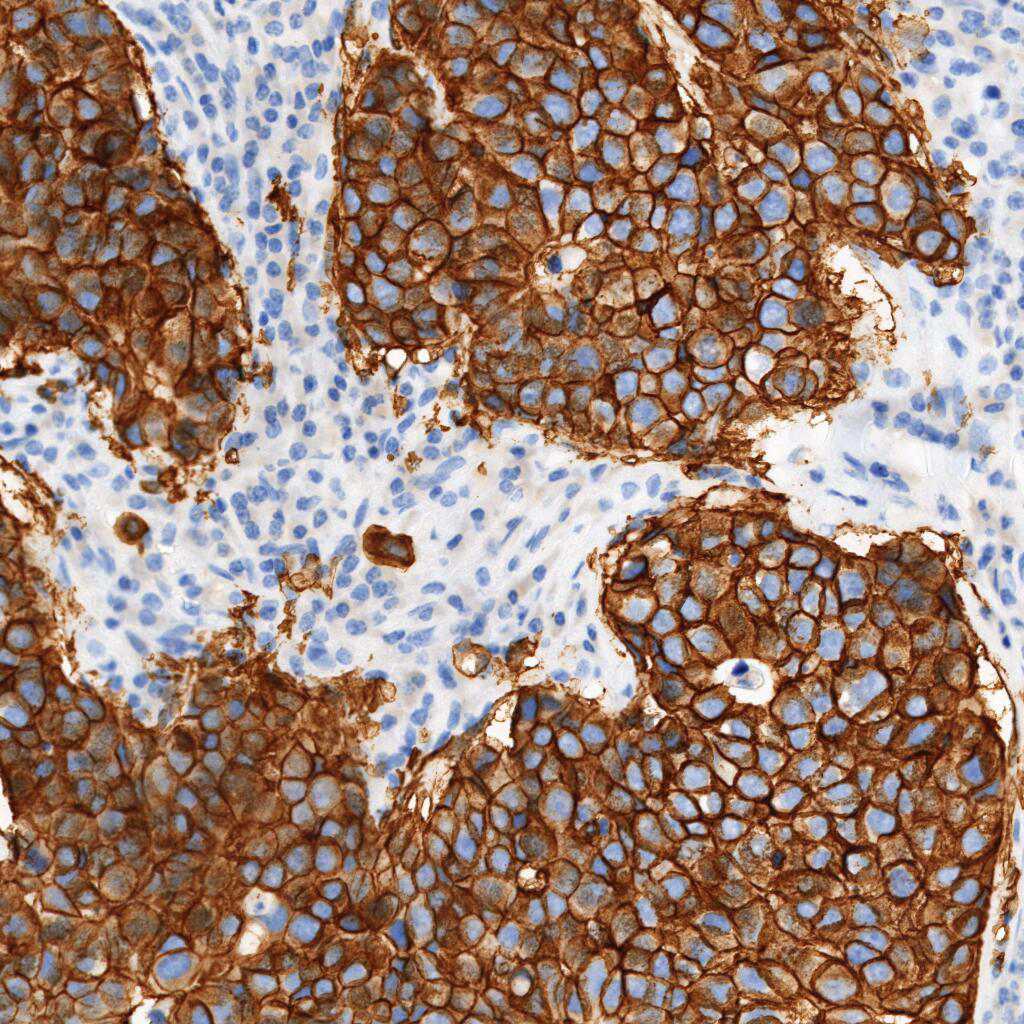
Breast carcinoma, HER2 immunostain.
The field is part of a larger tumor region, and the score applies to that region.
IHC score of the tumor region: 3+
Interpretation: positive